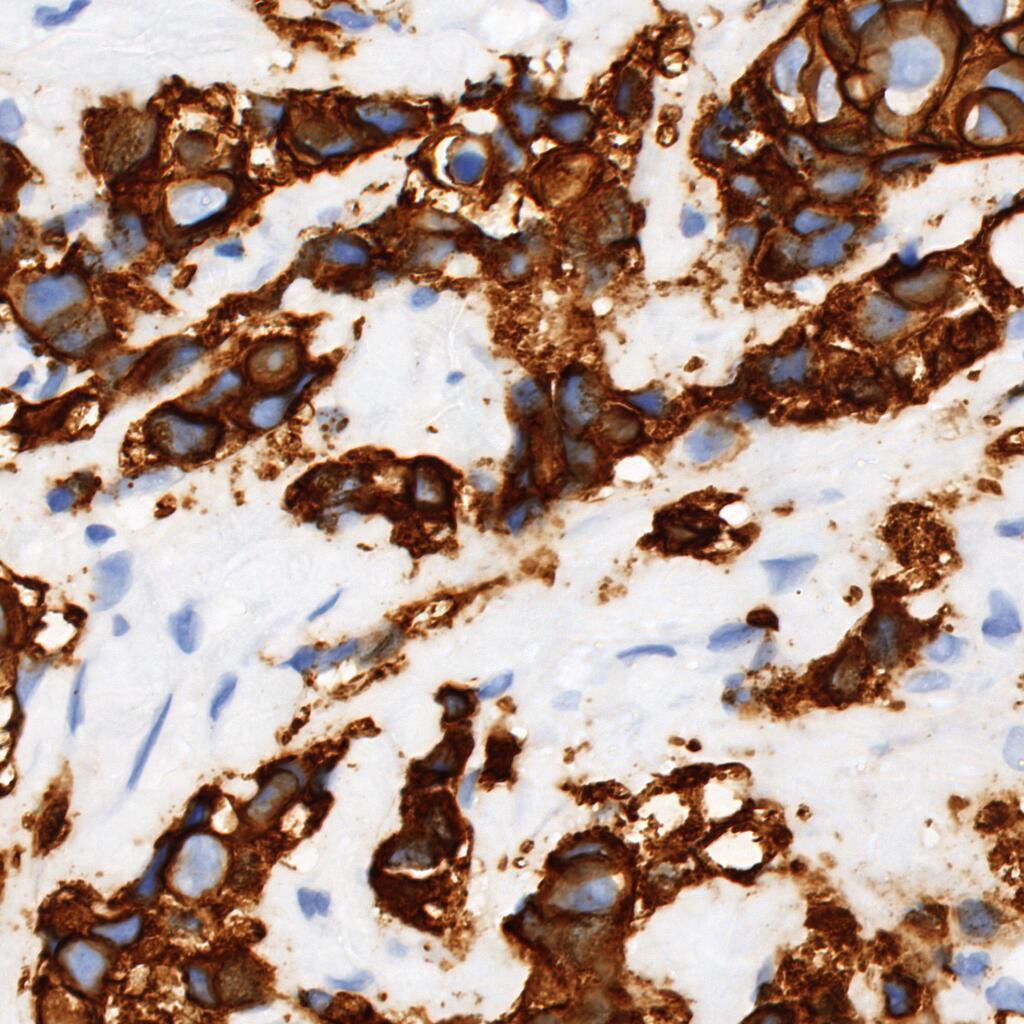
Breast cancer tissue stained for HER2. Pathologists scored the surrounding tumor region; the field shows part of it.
The region scores 3+, a score defined as intense, complete circumferential membrane staining in over 10% of tumor cells. The result is positive.